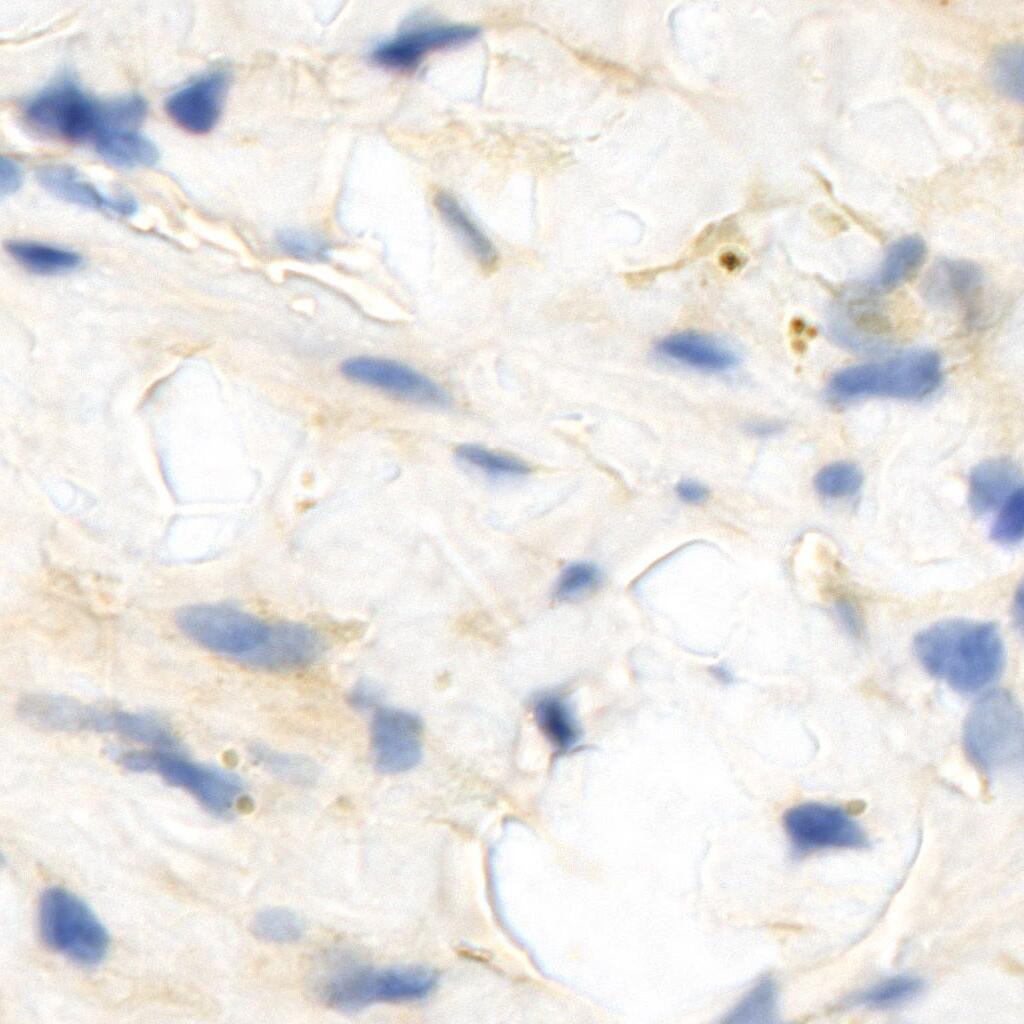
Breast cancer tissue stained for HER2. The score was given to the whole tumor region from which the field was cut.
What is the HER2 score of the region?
Region's HER2 IHC score: 0, negative.